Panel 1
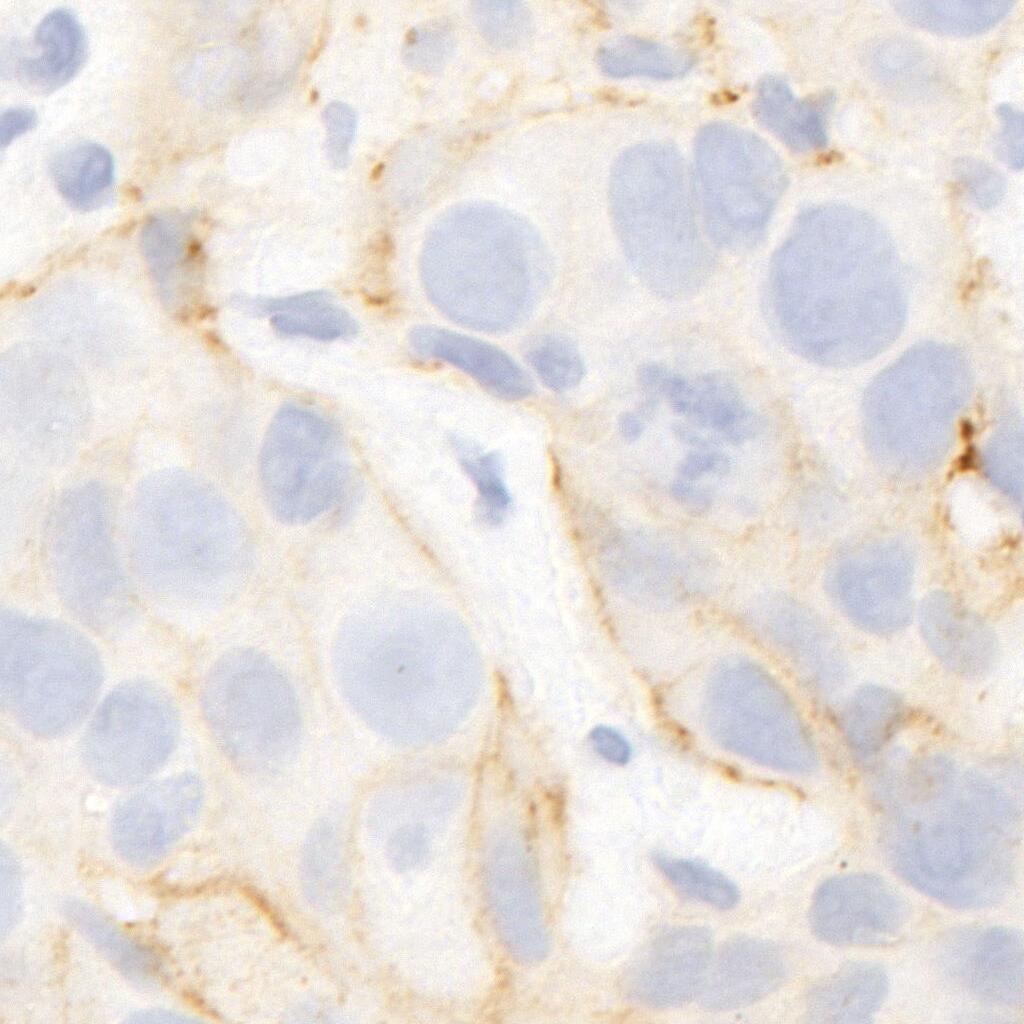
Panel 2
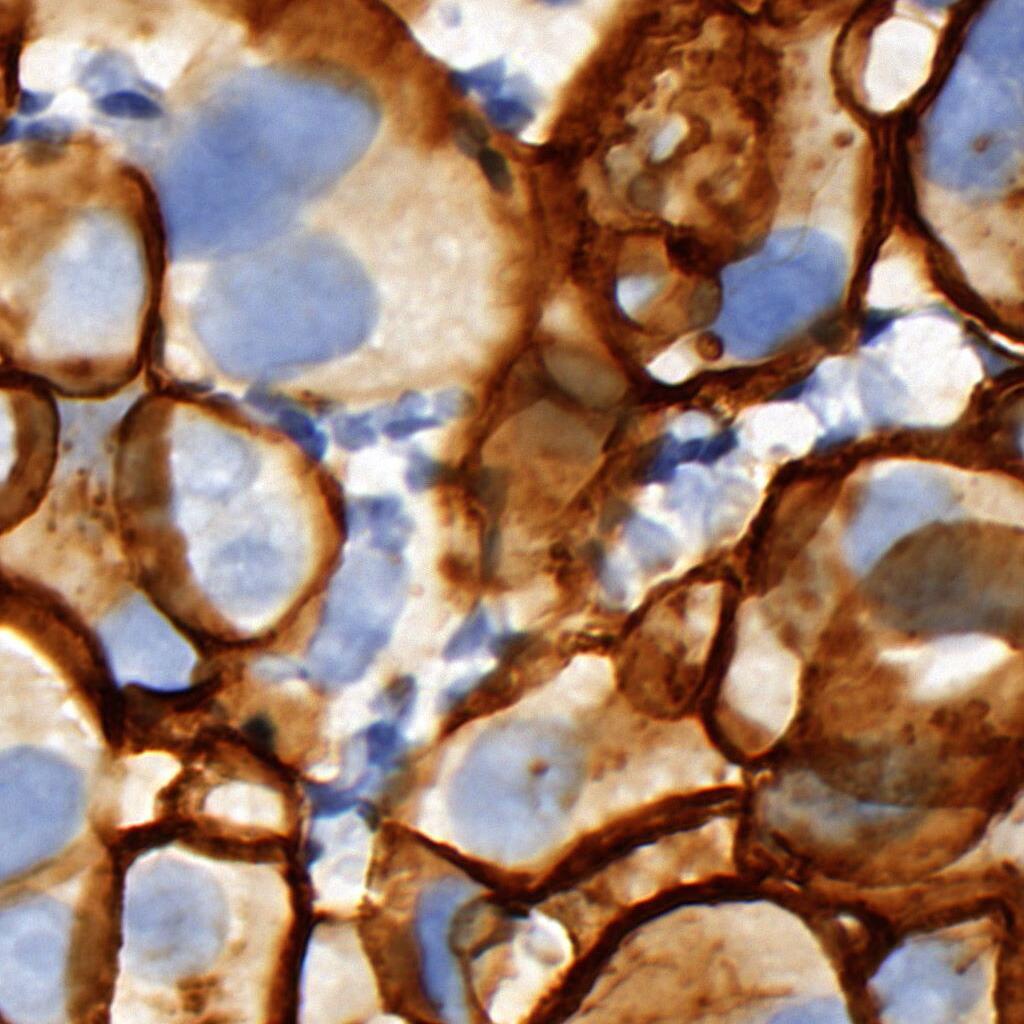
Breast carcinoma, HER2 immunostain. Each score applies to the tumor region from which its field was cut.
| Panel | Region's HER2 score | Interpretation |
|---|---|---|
| 1 | 1+ | negative |
| 2 | 3+ | positive |